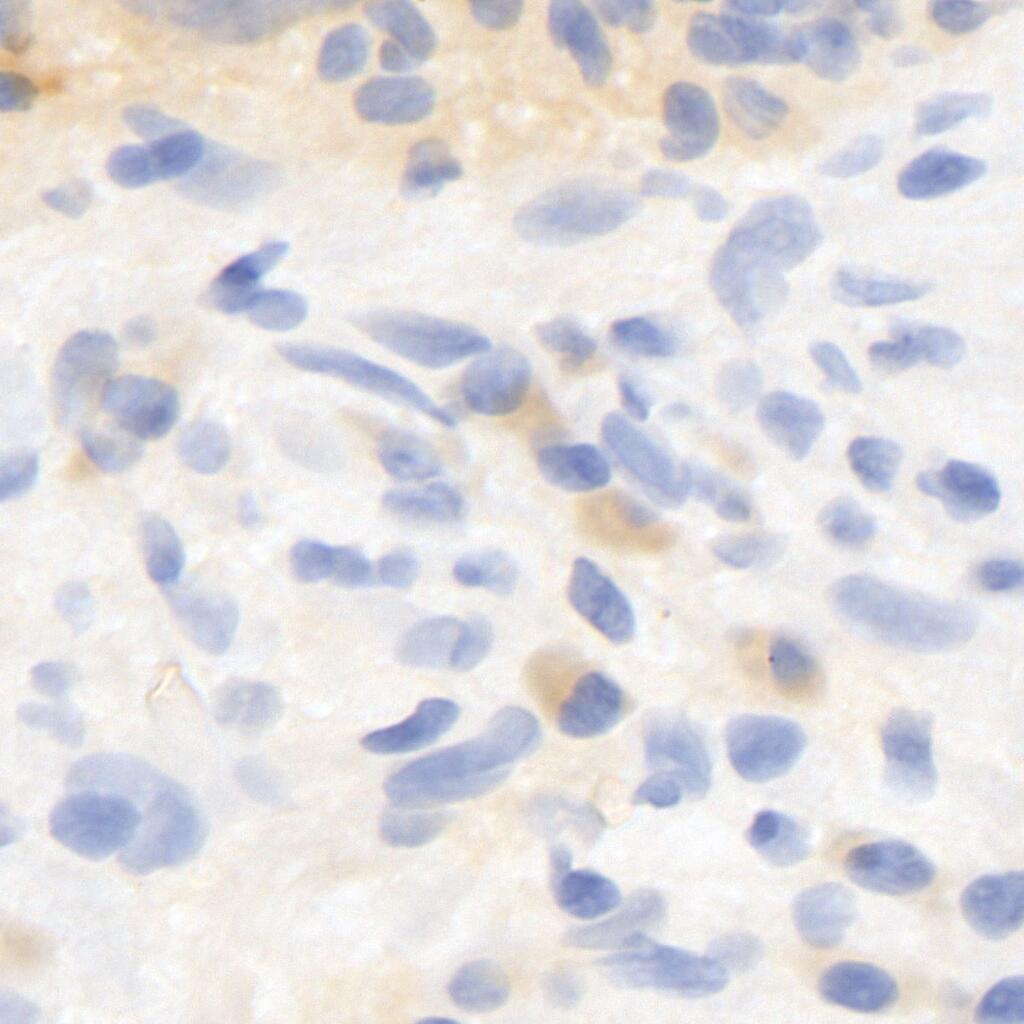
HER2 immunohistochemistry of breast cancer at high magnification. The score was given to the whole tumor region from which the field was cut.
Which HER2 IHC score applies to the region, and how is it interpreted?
The region is negative for HER2 by immunohistochemistry (score 0).